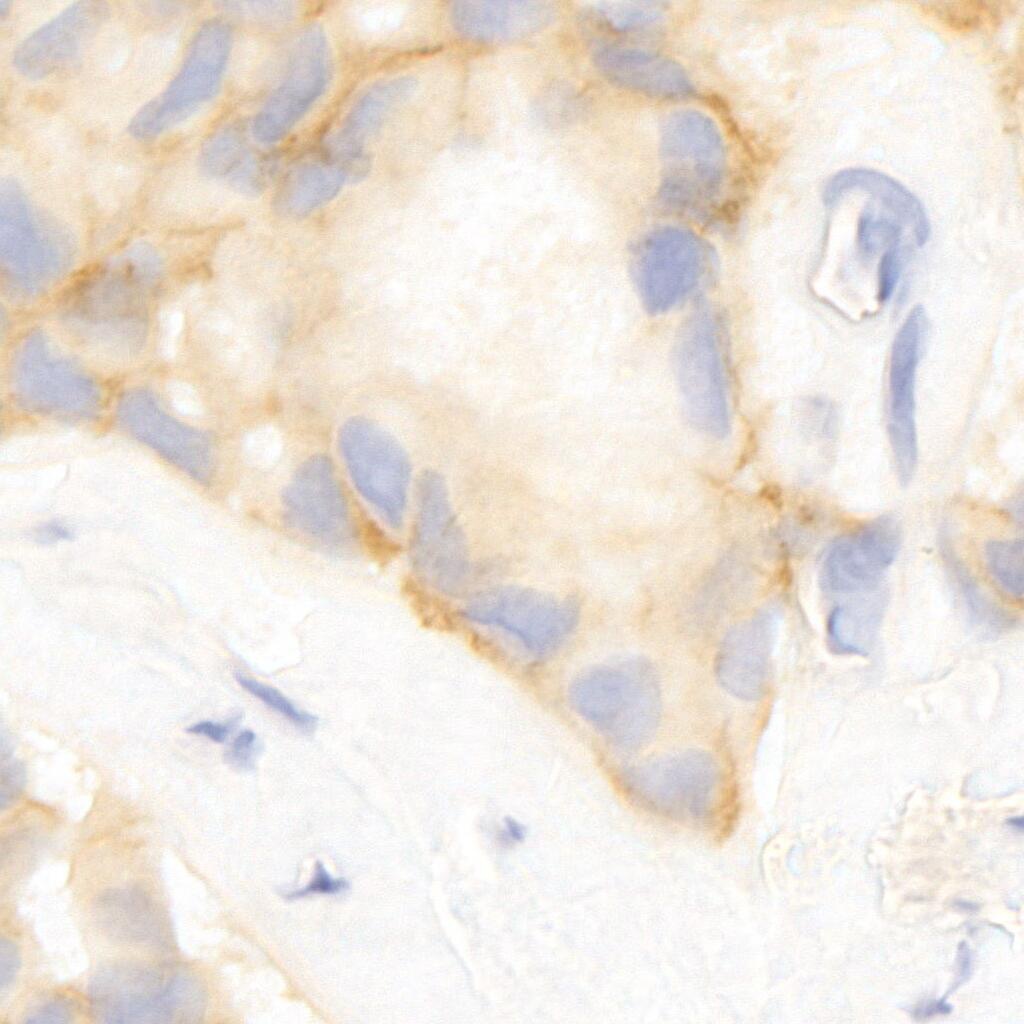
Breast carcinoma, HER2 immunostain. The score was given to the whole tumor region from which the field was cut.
Region's HER2 IHC score: 1+
Interpretation: negative